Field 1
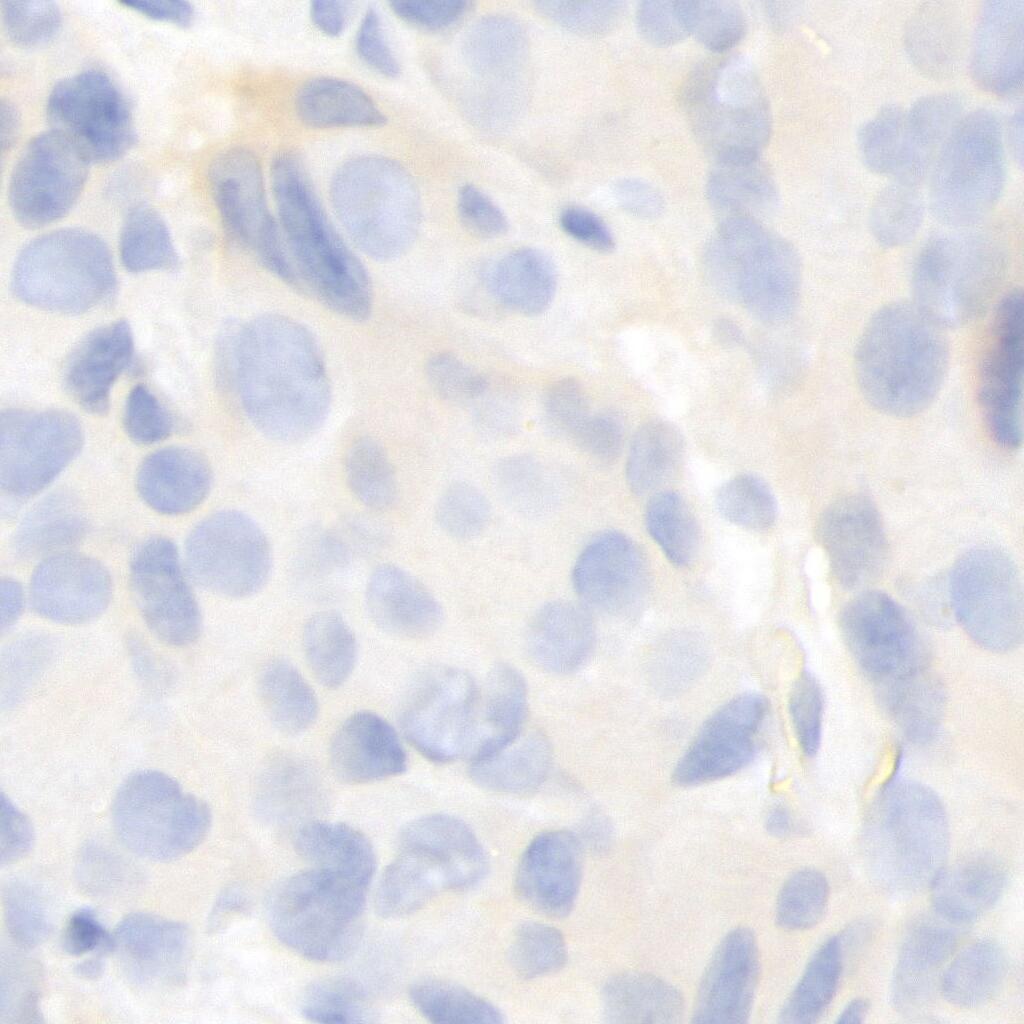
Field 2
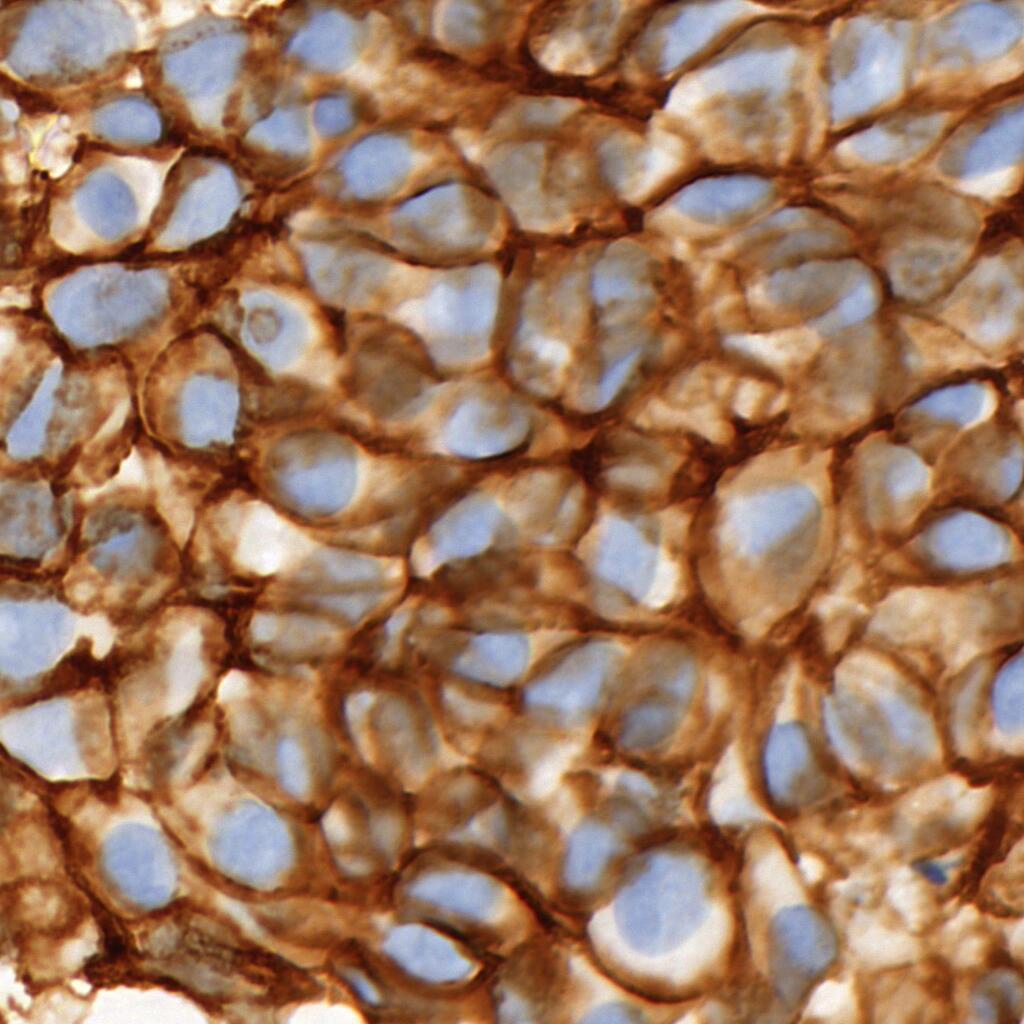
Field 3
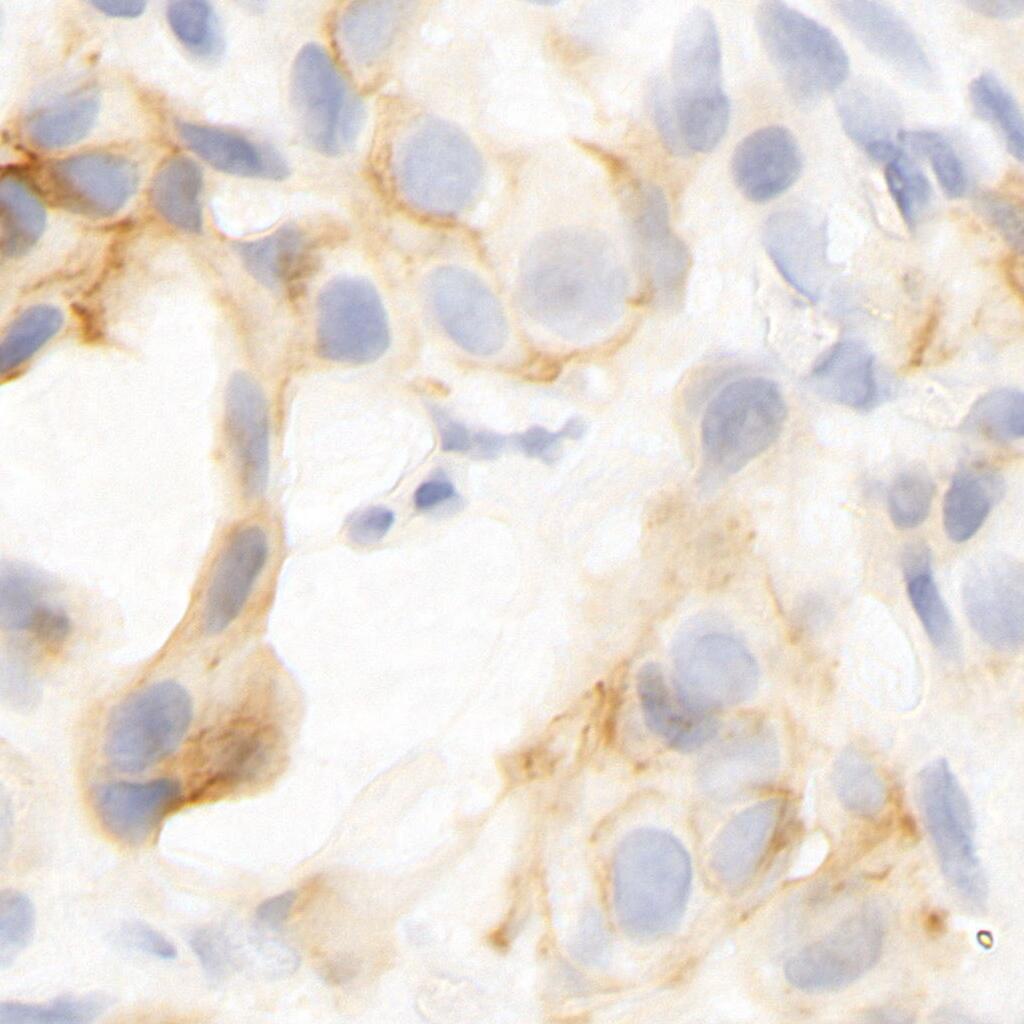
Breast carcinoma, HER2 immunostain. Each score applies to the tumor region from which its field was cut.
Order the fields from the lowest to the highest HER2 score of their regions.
Field 1 (0), Field 3 (1+), Field 2 (3+).
Field 1: negative.
Field 2: positive.
Field 3: negative.